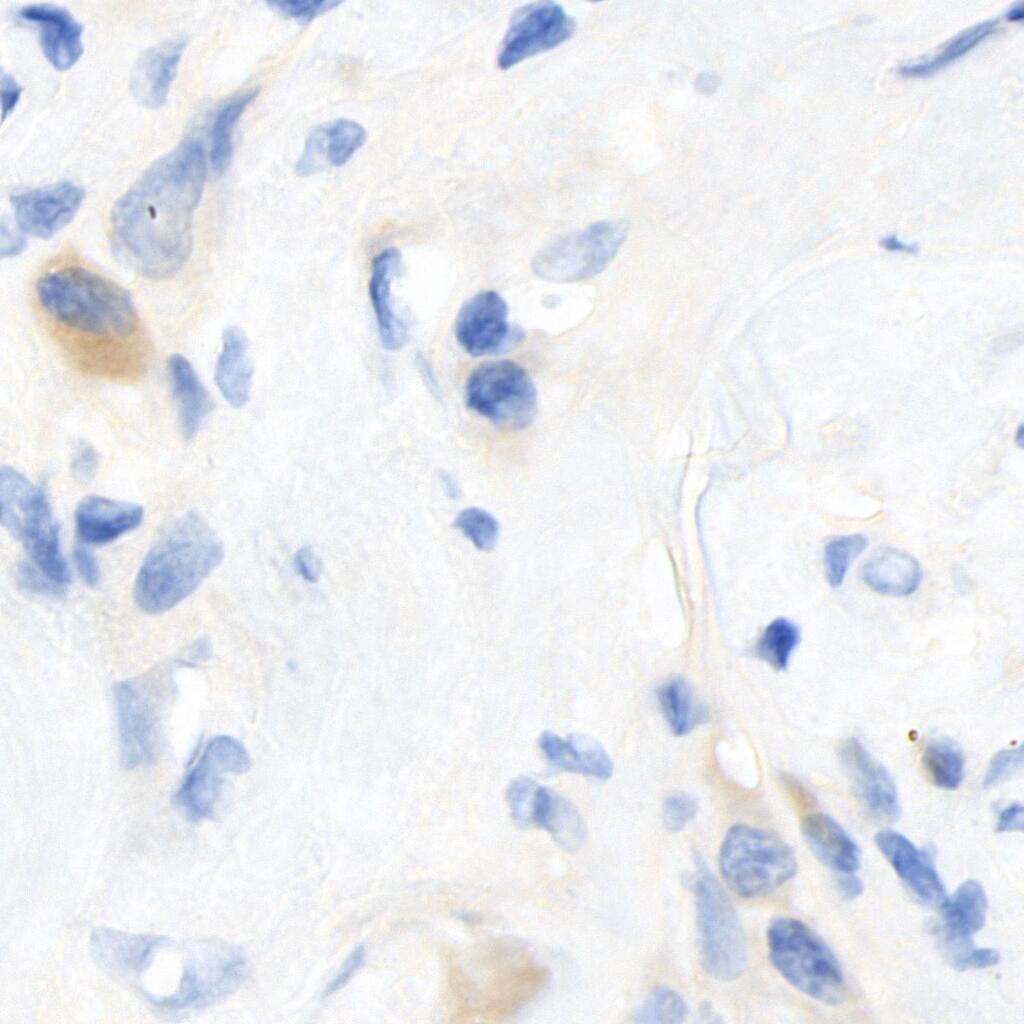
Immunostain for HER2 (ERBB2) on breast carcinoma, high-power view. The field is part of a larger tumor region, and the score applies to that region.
The region scores 0, which is negative.